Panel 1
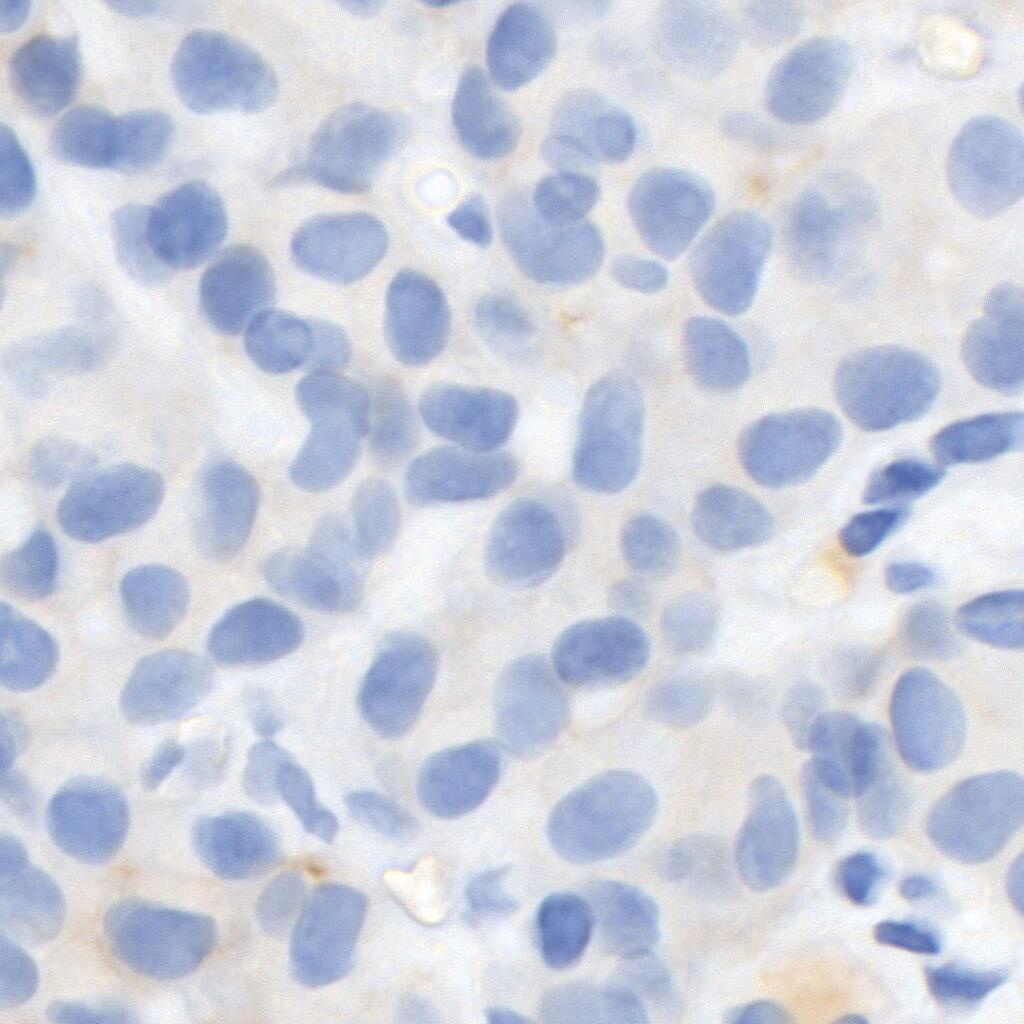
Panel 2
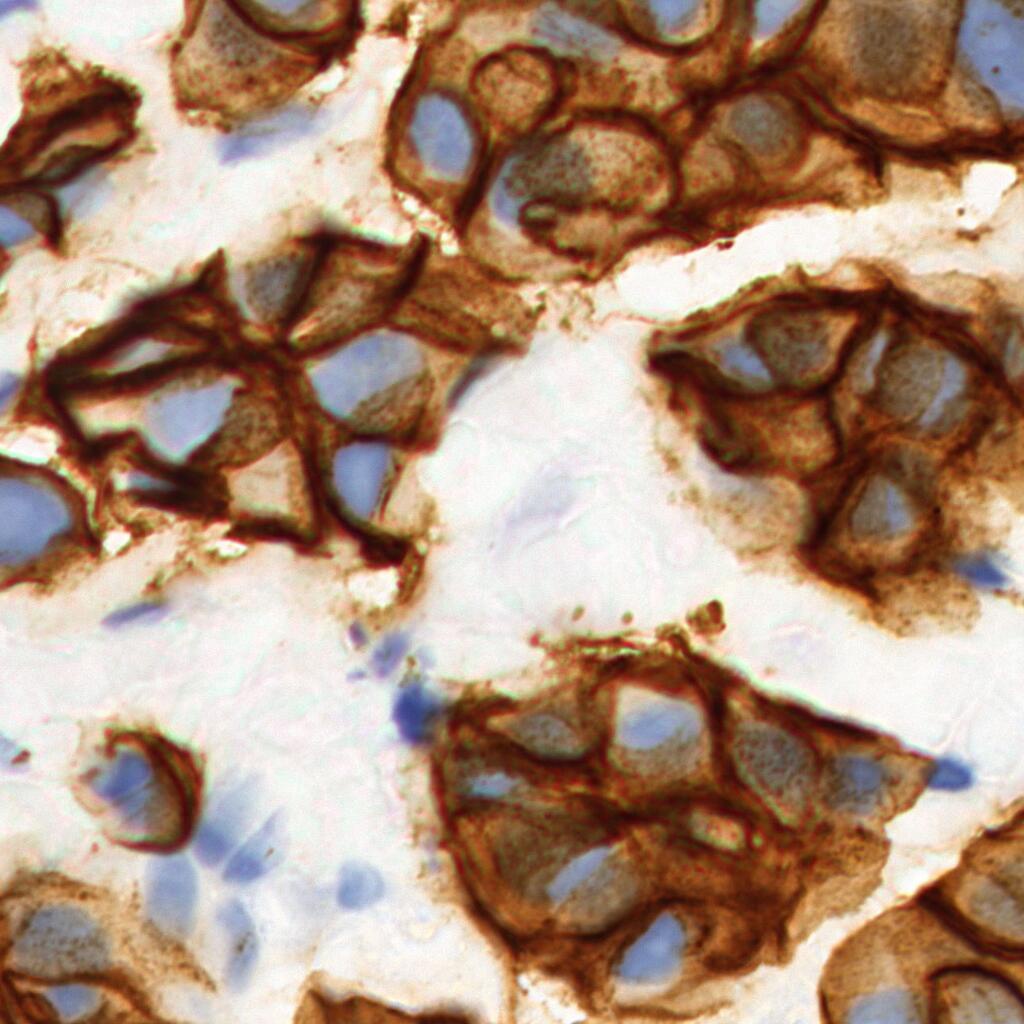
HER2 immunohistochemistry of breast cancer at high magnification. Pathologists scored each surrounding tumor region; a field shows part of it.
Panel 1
{"region_her2_score": "0", "interpretation": "negative"}
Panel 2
{"region_her2_ihc_score": "3+", "interpretation": "positive"}